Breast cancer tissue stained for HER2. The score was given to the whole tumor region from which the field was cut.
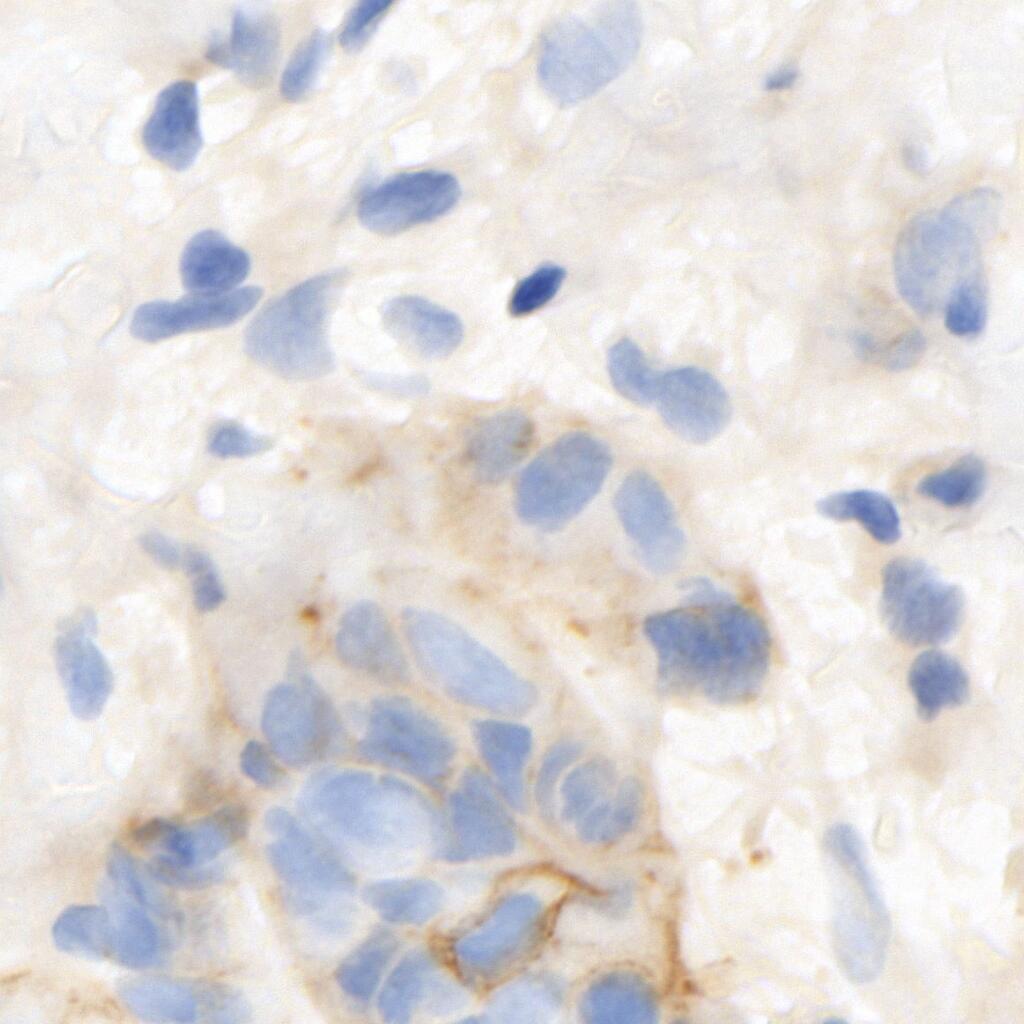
HER2 score of the region: 1+
Interpretation: negative